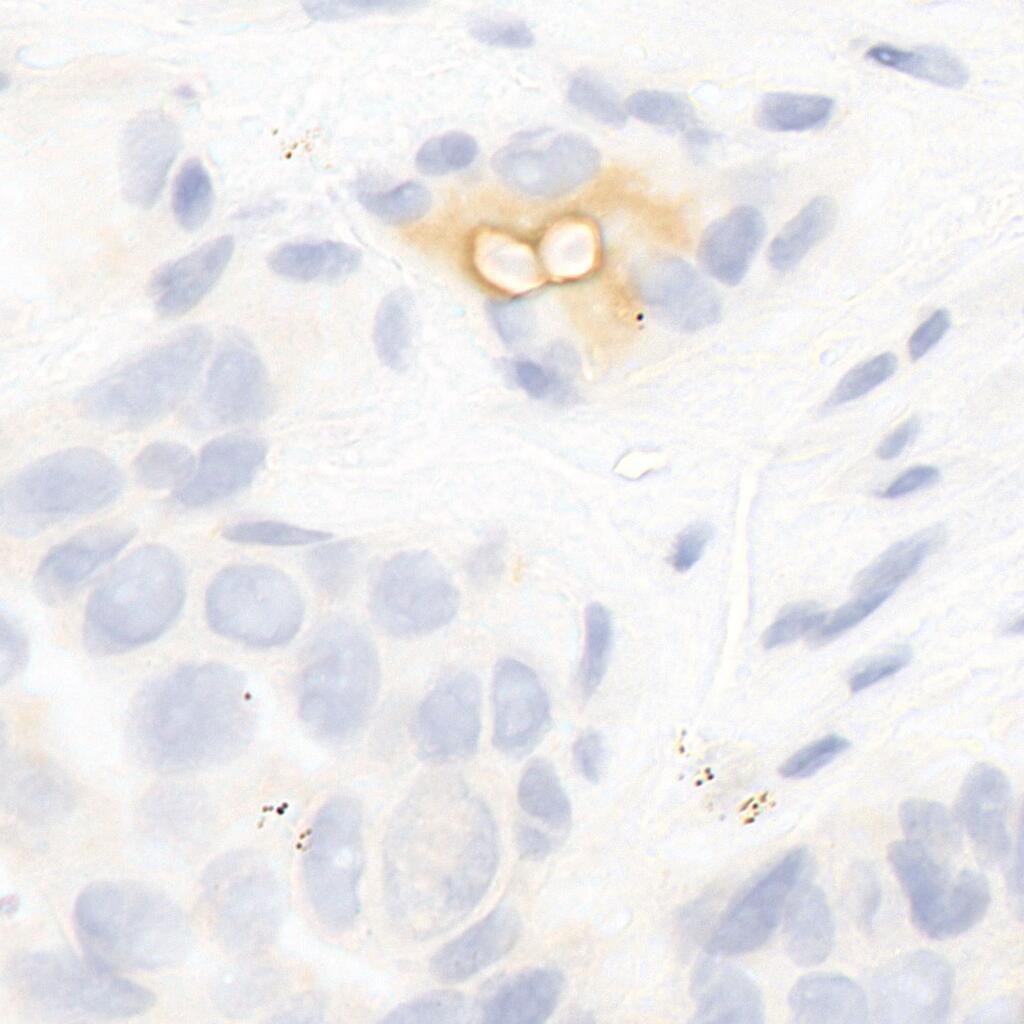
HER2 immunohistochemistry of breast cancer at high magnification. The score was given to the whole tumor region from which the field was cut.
{"region_her2_score": "0", "interpretation": "negative"}